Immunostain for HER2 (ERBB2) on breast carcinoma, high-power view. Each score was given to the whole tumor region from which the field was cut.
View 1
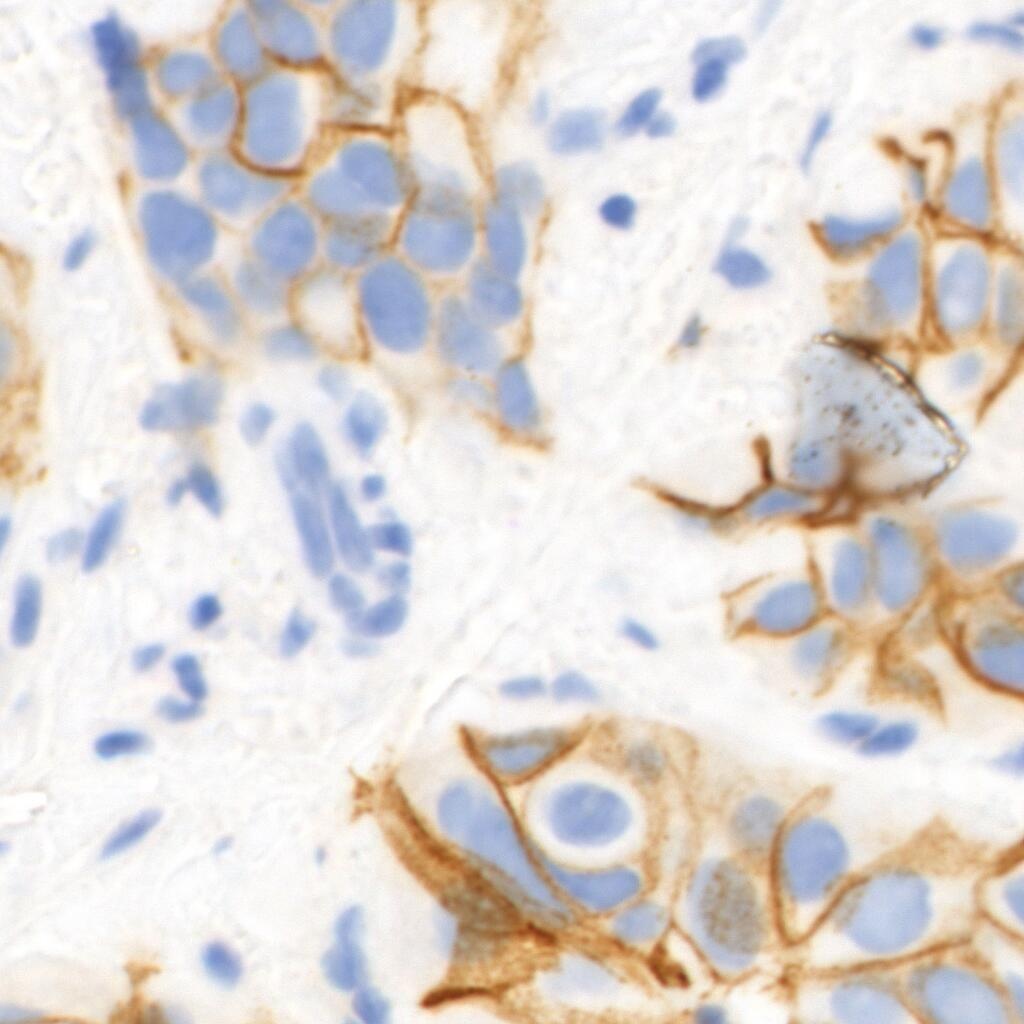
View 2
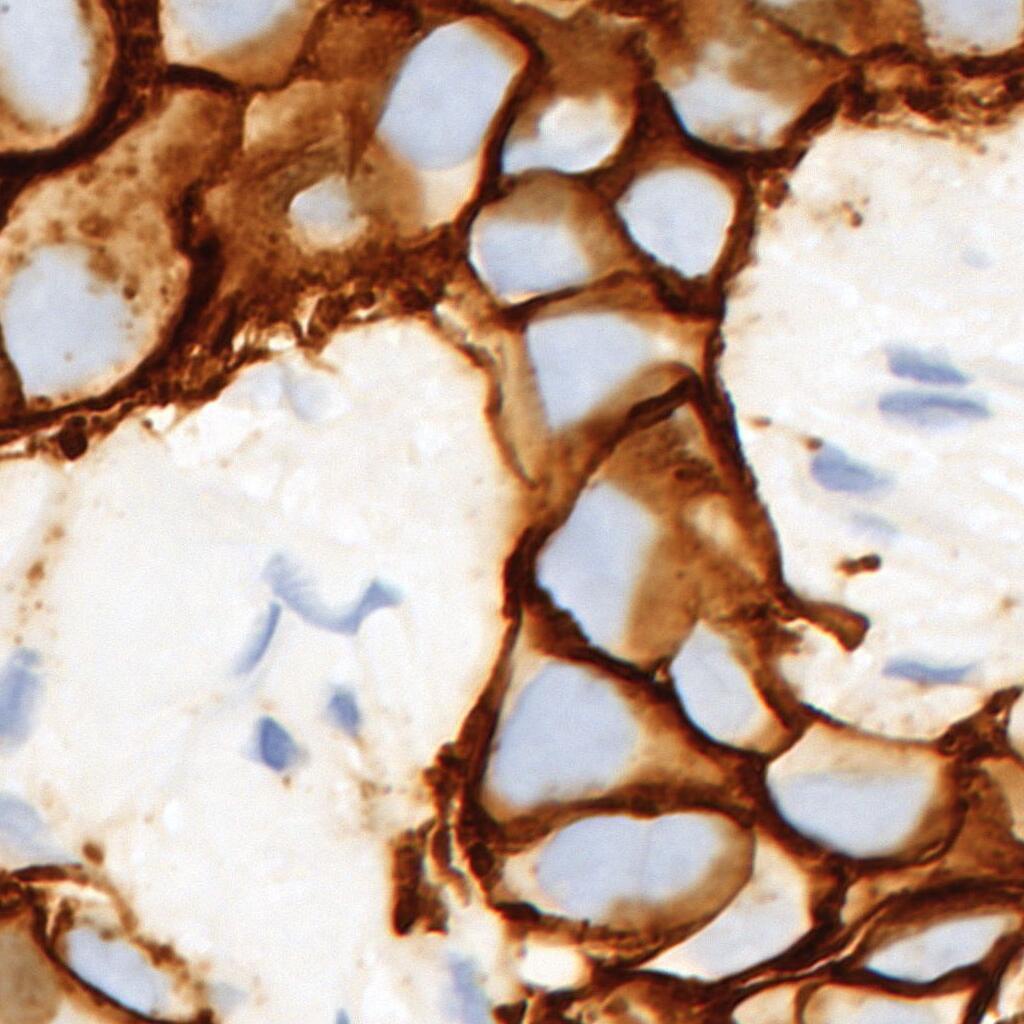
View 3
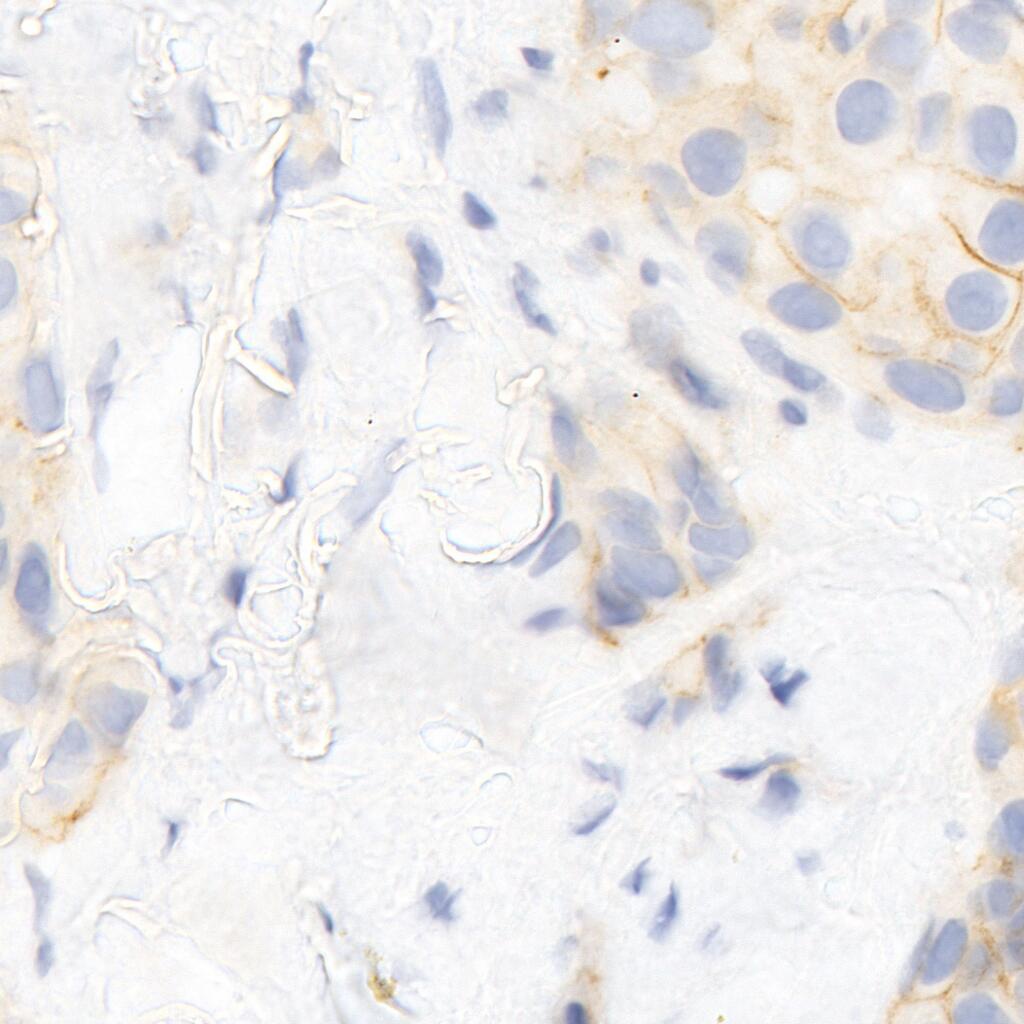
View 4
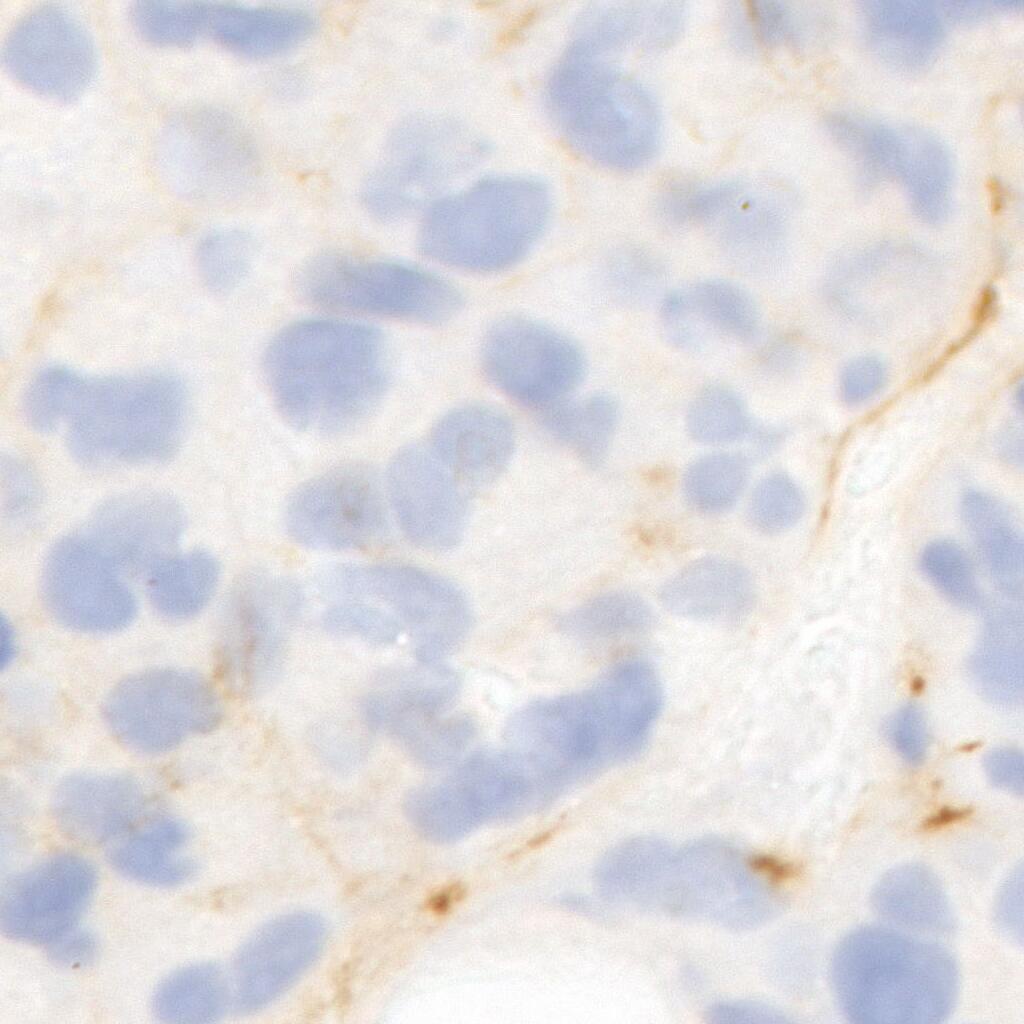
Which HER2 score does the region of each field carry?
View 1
IHC score of the tumor region: 2+ (equivocal).
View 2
The region scores 3+, a score defined as strong, complete circumferential membrane staining in more than 10% of tumor cells. The result is positive.
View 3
IHC score of the tumor region: 1+, negative. This score means faint or weak, incomplete membrane staining.
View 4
The region scores 1+, a score defined as faint or weak, incomplete membrane staining. The result is negative.